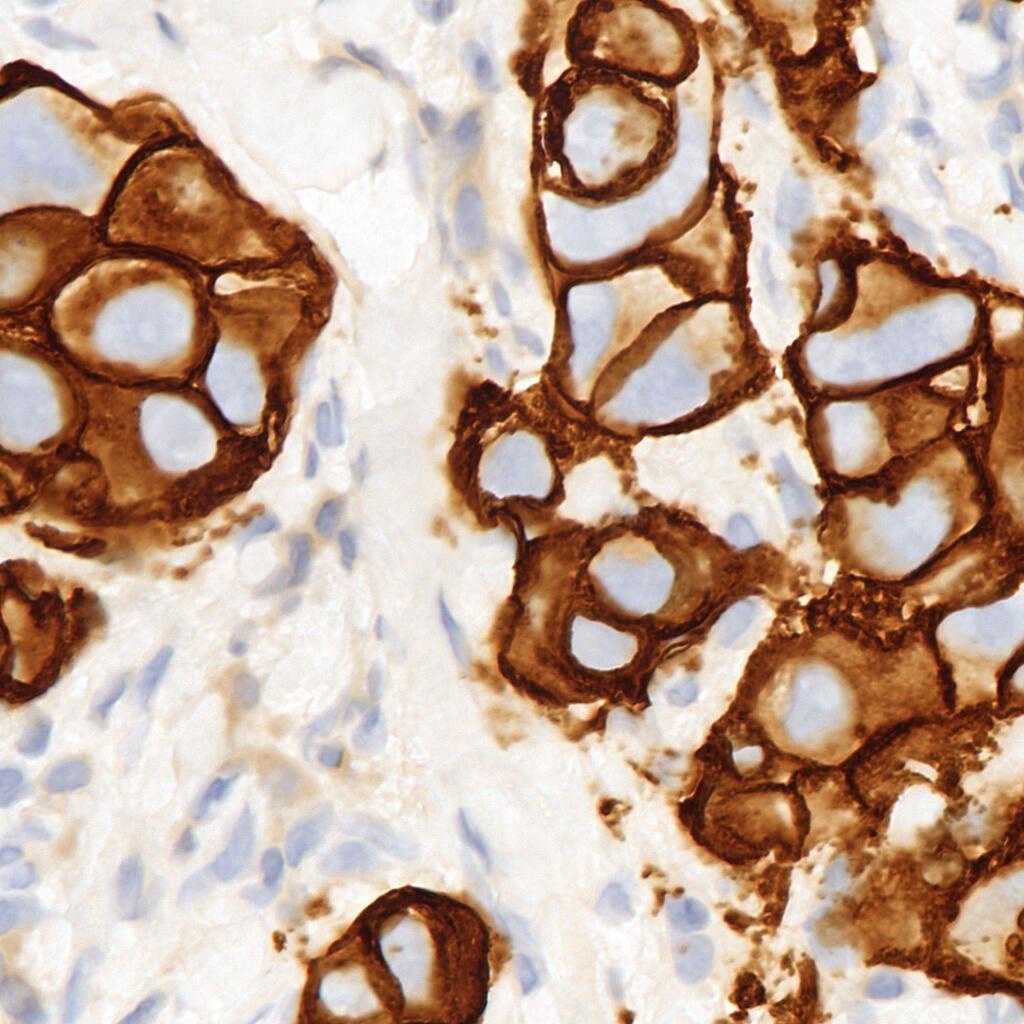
Breast carcinoma, HER2 immunostain.
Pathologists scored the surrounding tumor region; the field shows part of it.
Region's HER2 IHC score: 3+
Interpretation: positive